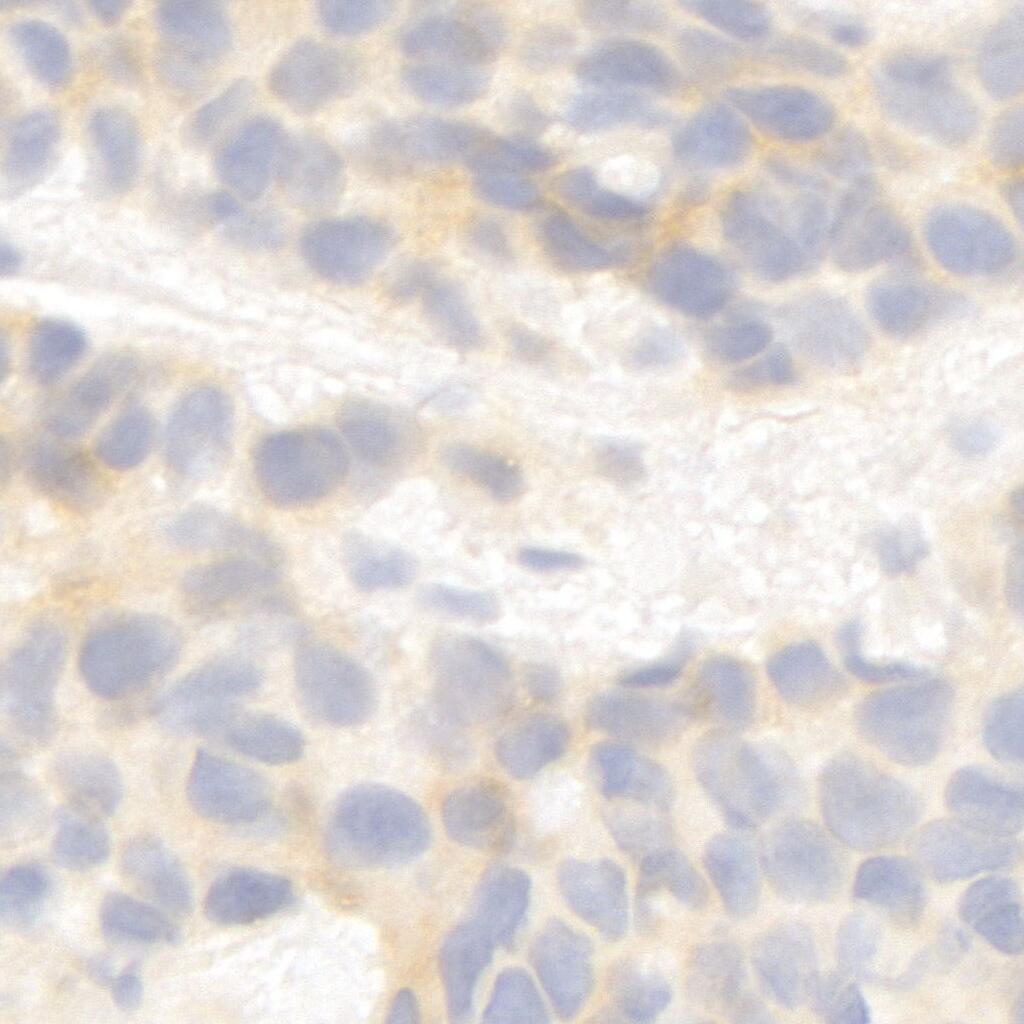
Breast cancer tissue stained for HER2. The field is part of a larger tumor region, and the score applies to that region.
Region's HER2 IHC score: 0
Interpretation: negative